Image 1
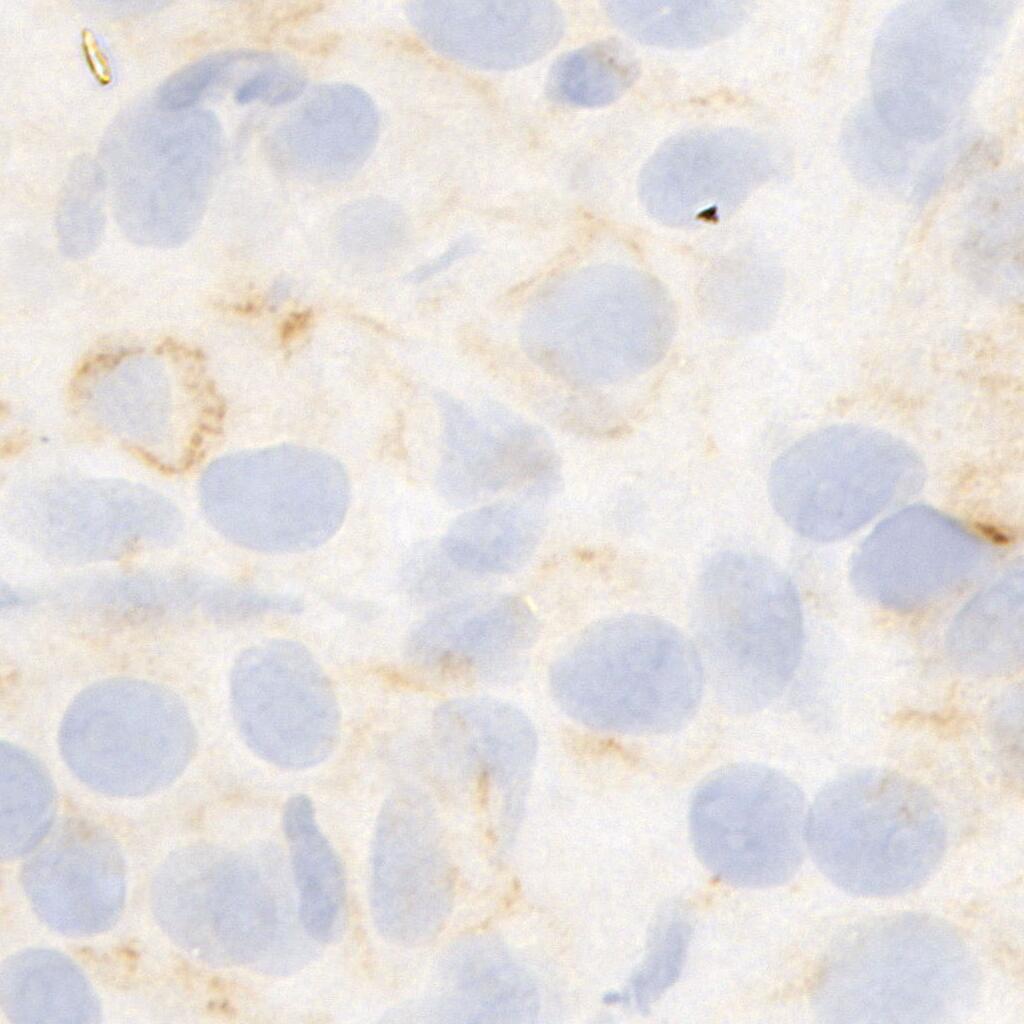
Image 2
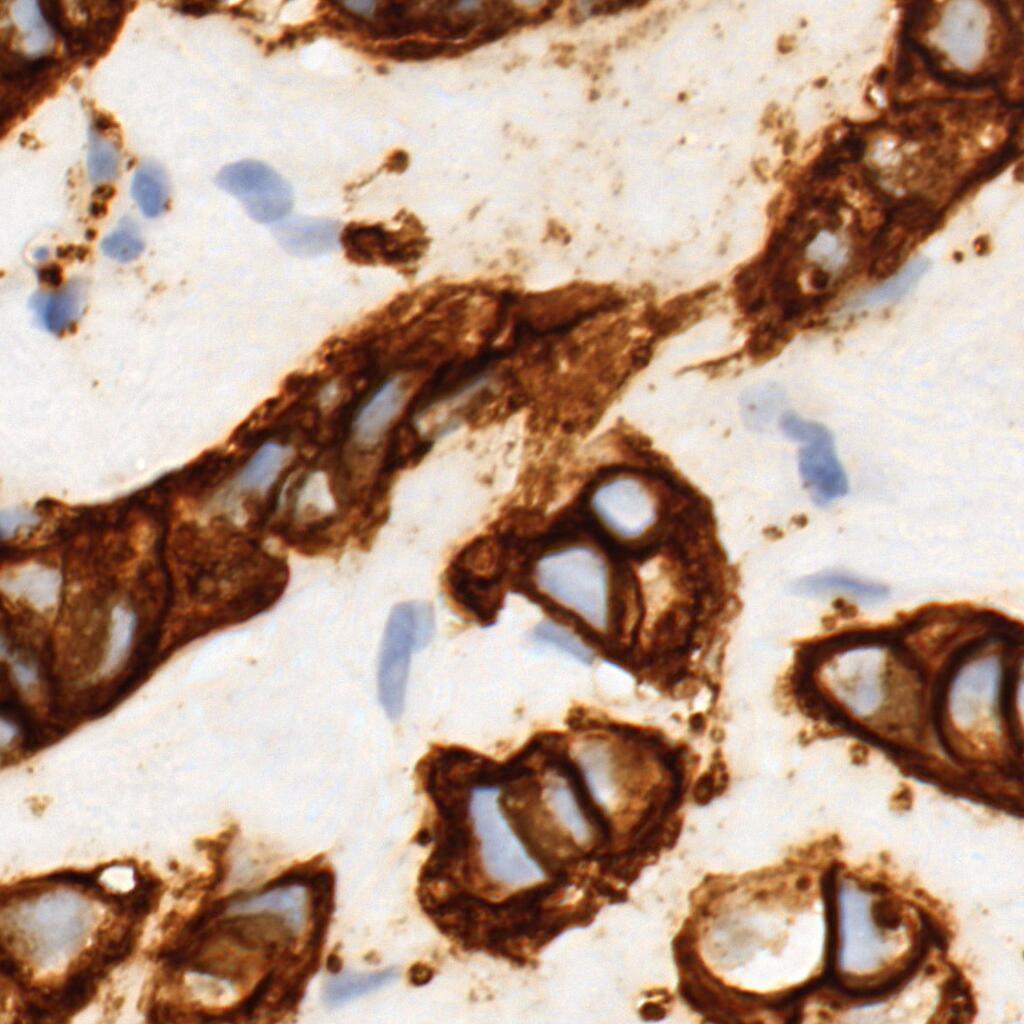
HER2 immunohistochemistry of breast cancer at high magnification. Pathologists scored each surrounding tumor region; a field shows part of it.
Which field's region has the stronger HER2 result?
The region of Image 2 (3+) scores higher than the region of Image 1 (1+).
Image 1: negative.
Image 2: positive.